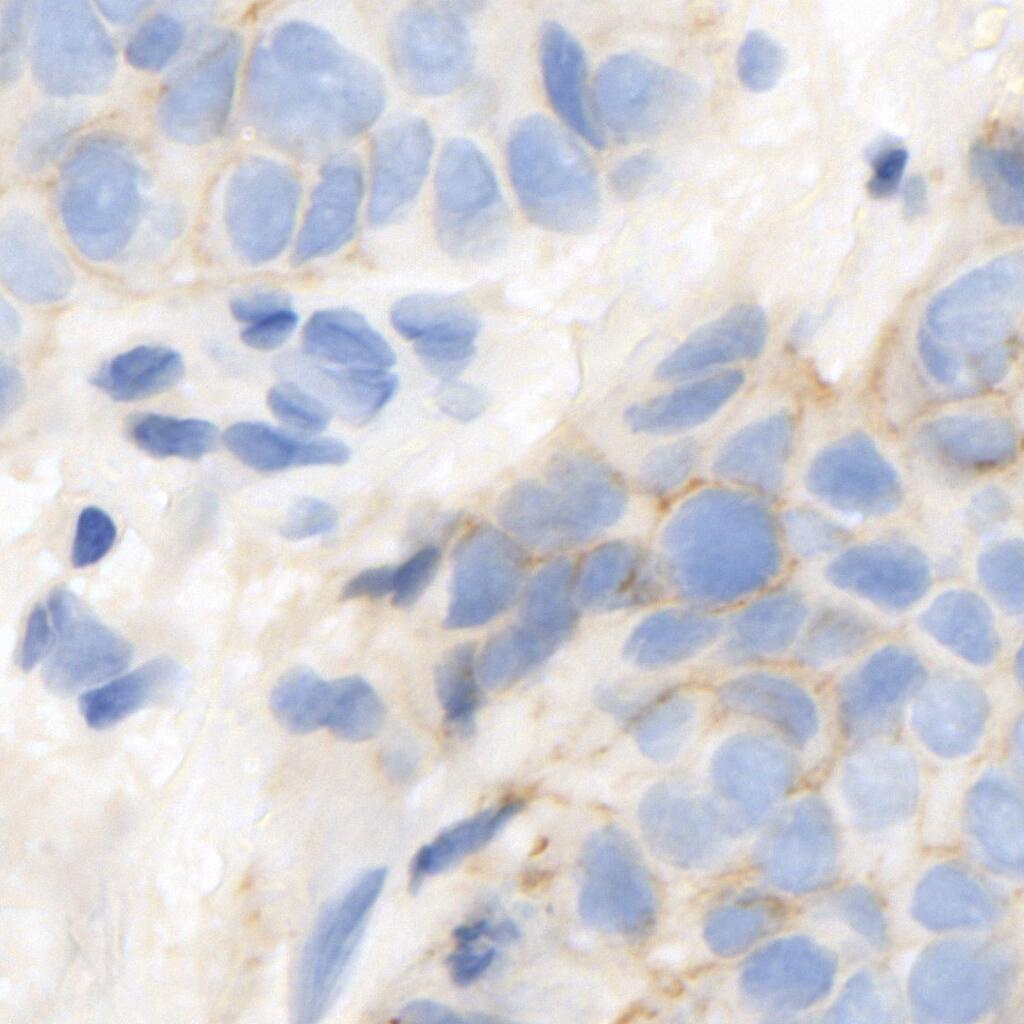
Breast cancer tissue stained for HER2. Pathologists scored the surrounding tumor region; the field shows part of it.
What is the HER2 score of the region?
The region is negative for HER2 by immunohistochemistry (score 1+).